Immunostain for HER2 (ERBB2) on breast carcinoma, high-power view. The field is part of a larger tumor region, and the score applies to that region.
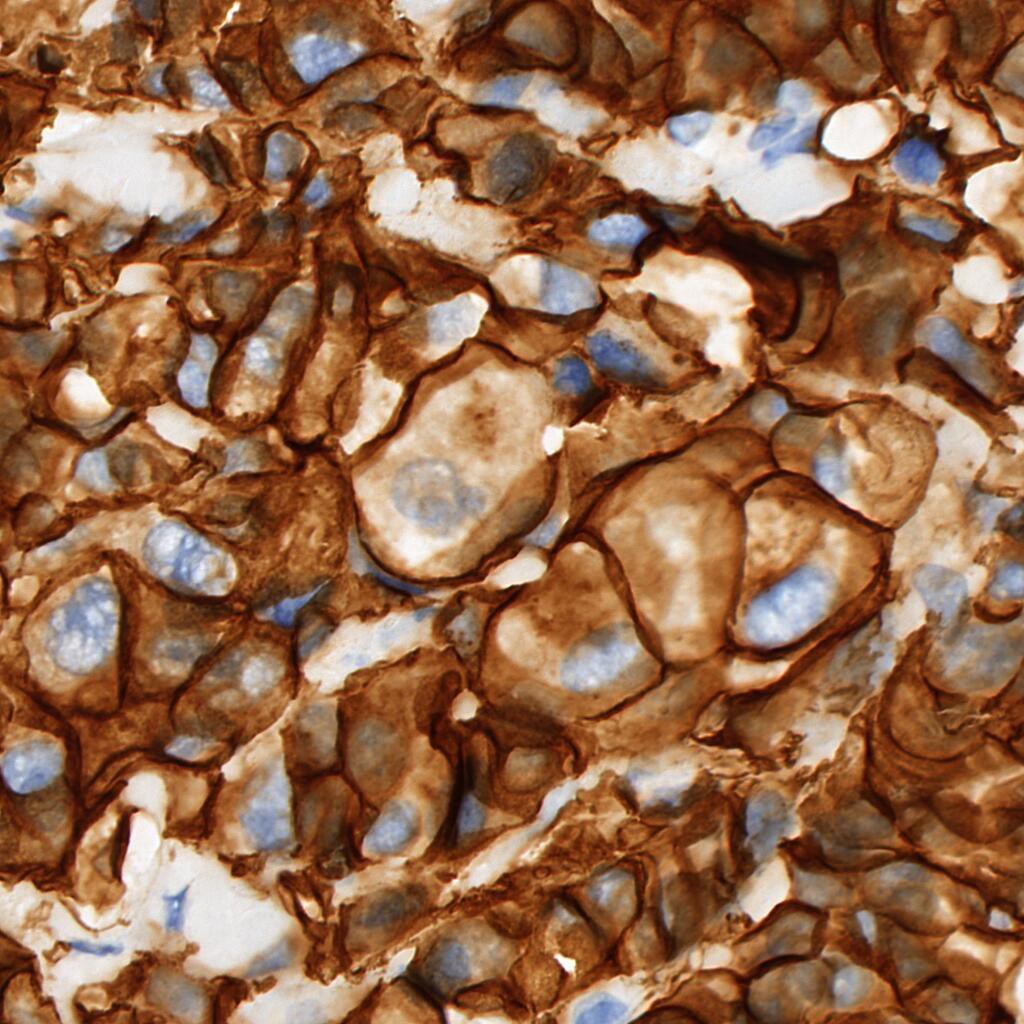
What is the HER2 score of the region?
The region is positive for HER2 by immunohistochemistry (score 3+). One field does not decide a patient's score, which is read over all tumor cells in the specimen.